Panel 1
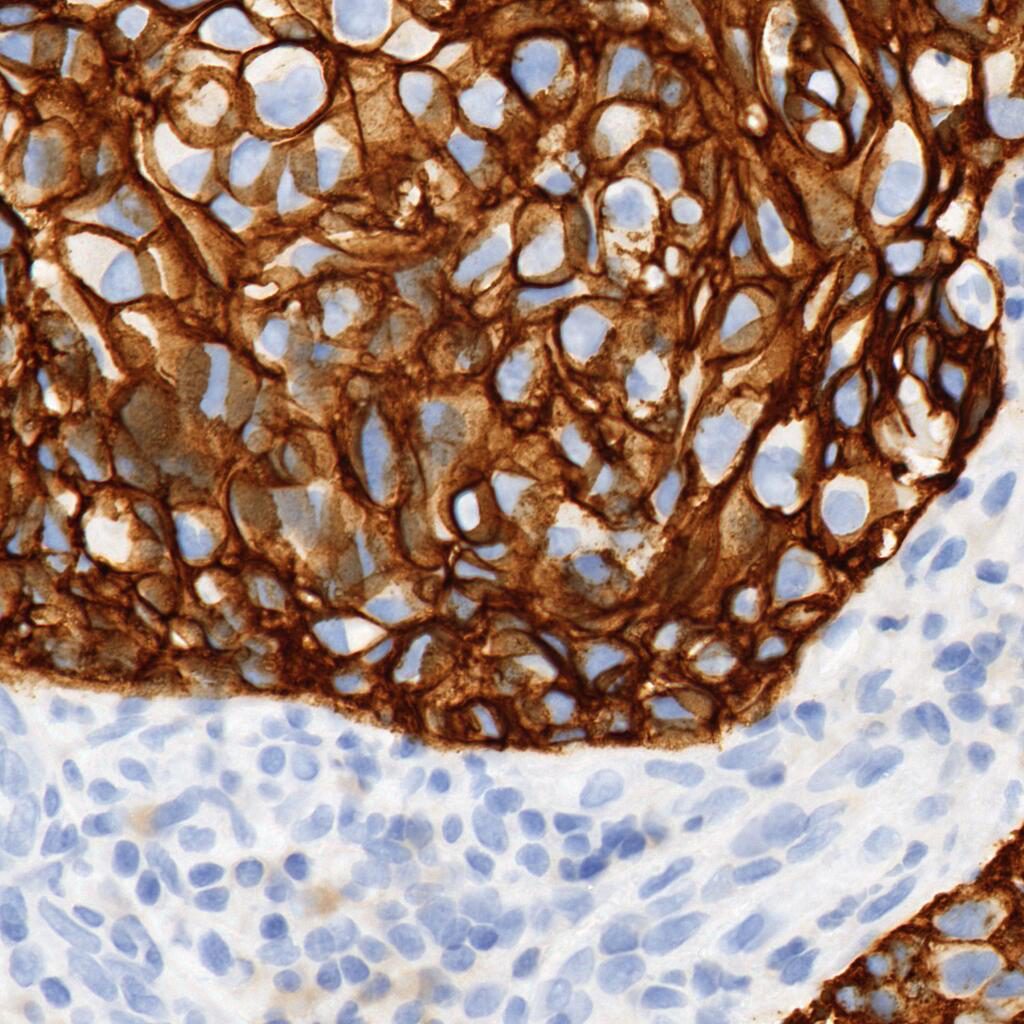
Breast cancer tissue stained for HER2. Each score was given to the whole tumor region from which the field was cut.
IHC score of the tumor region: 3+, positive. This score means intense, complete circumferential membrane staining in over 10% of tumor cells. A patient's HER2 score is read over the whole tumor, not one field.
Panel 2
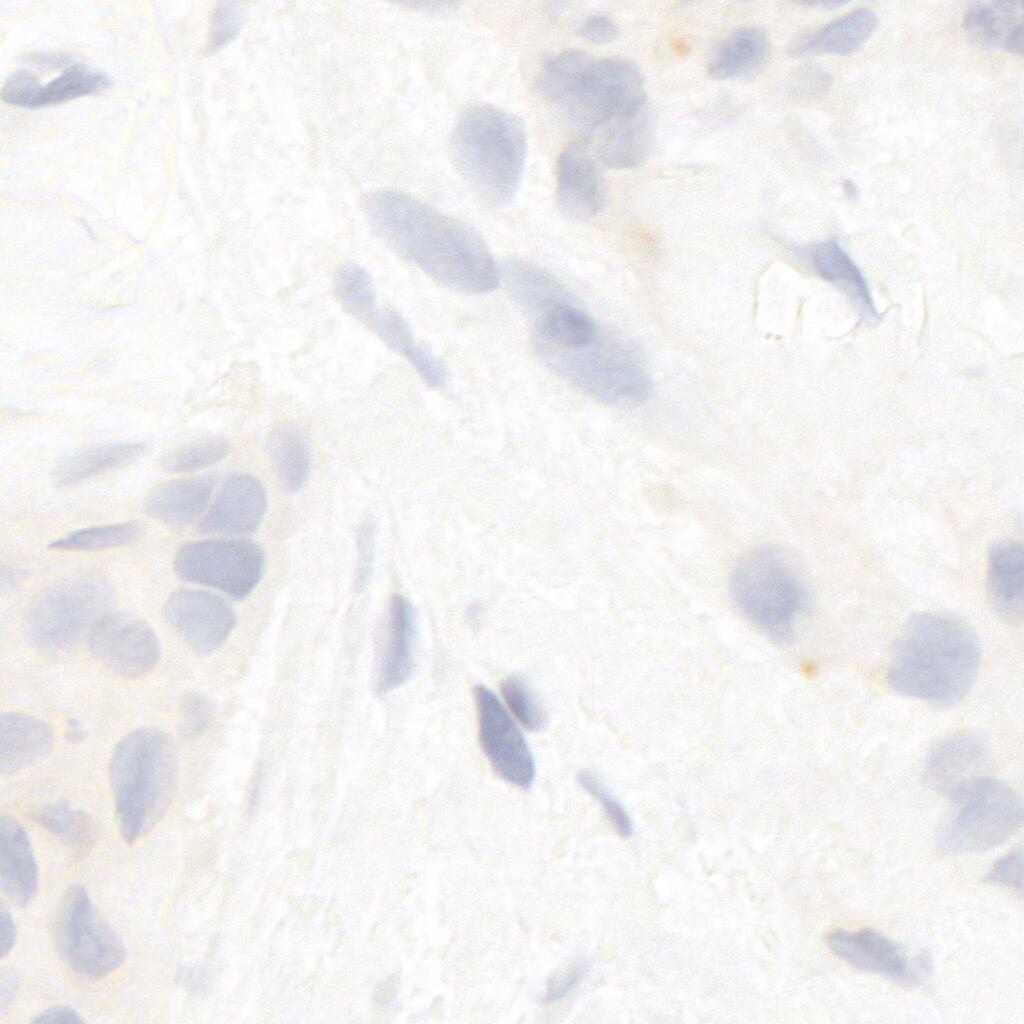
The region is negative for HER2 by immunohistochemistry (score 0).
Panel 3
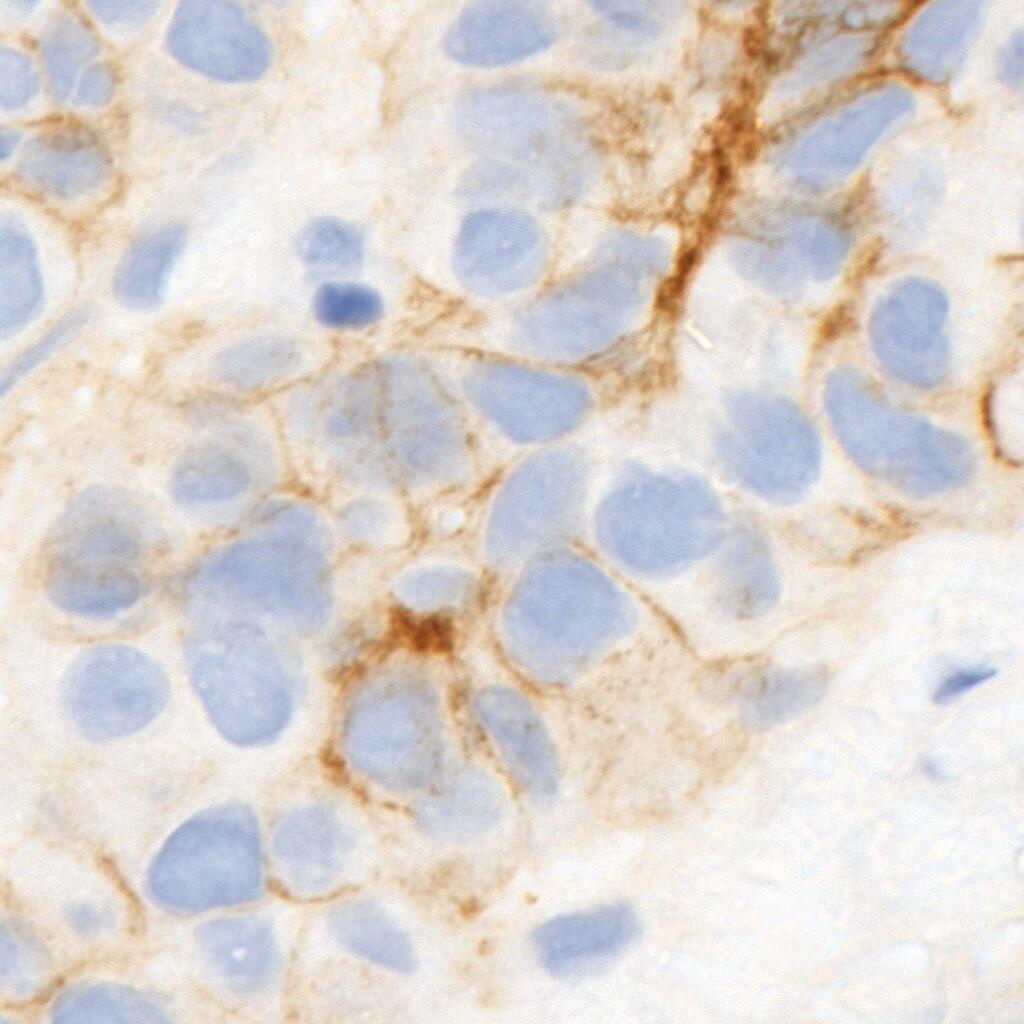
IHC score of the tumor region: 1+, negative.